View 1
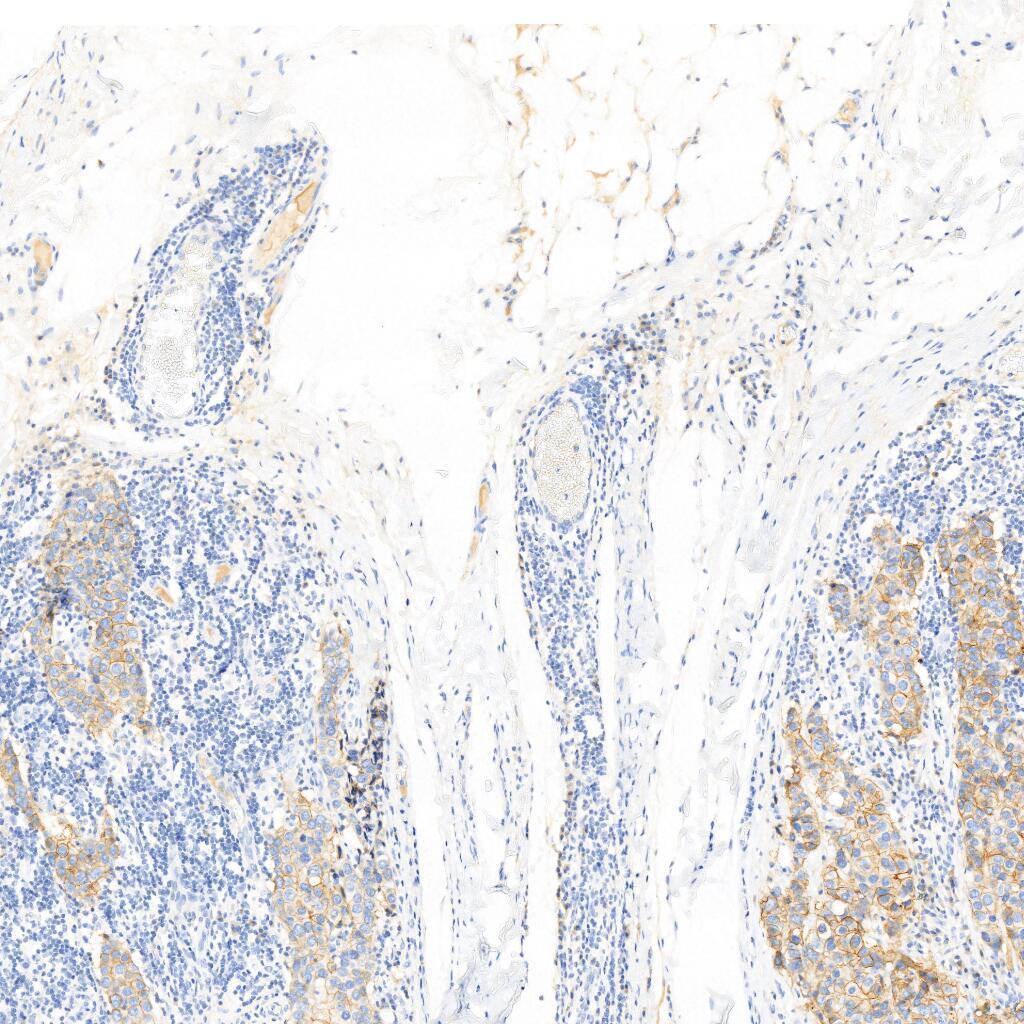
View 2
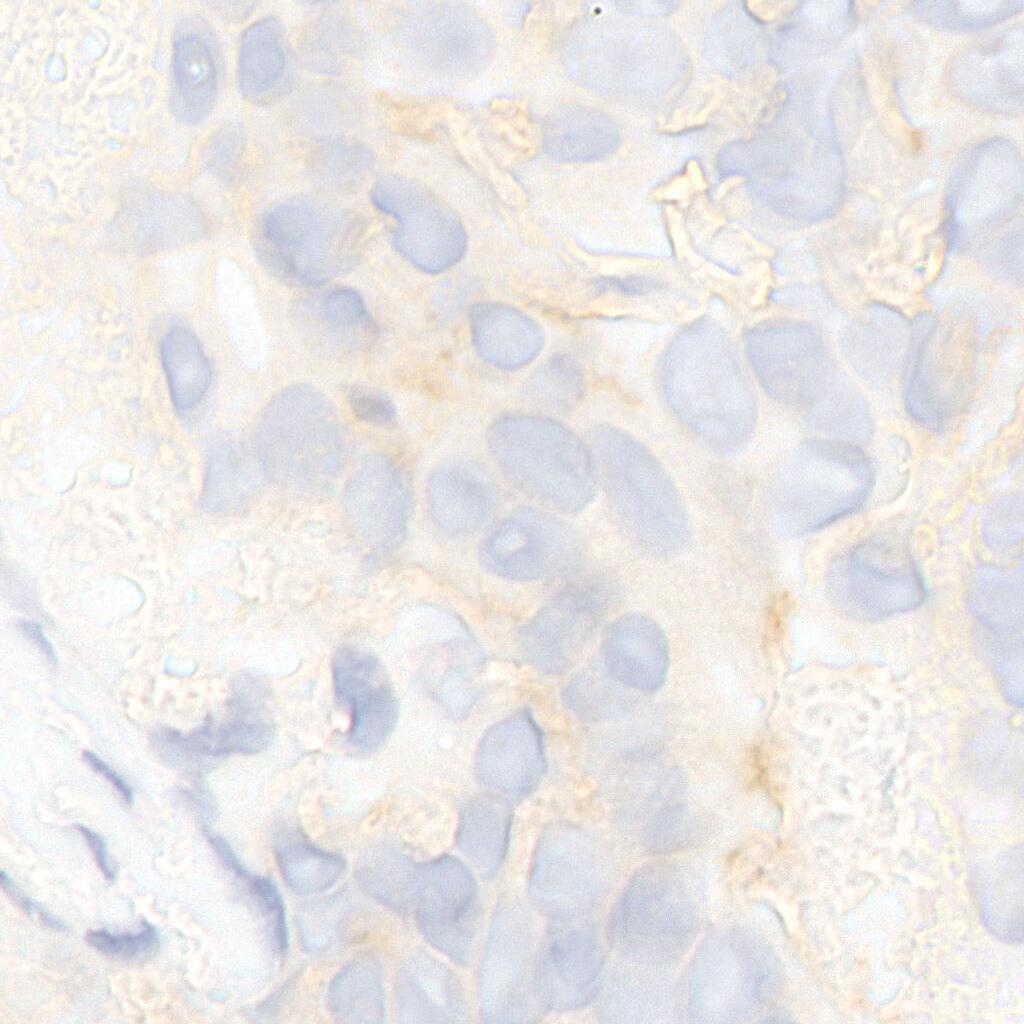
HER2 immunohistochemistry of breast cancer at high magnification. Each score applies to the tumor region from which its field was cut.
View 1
HER2 score of the region: 2+
Interpretation: equivocal
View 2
HER2 score of the region: 0
Interpretation: negative